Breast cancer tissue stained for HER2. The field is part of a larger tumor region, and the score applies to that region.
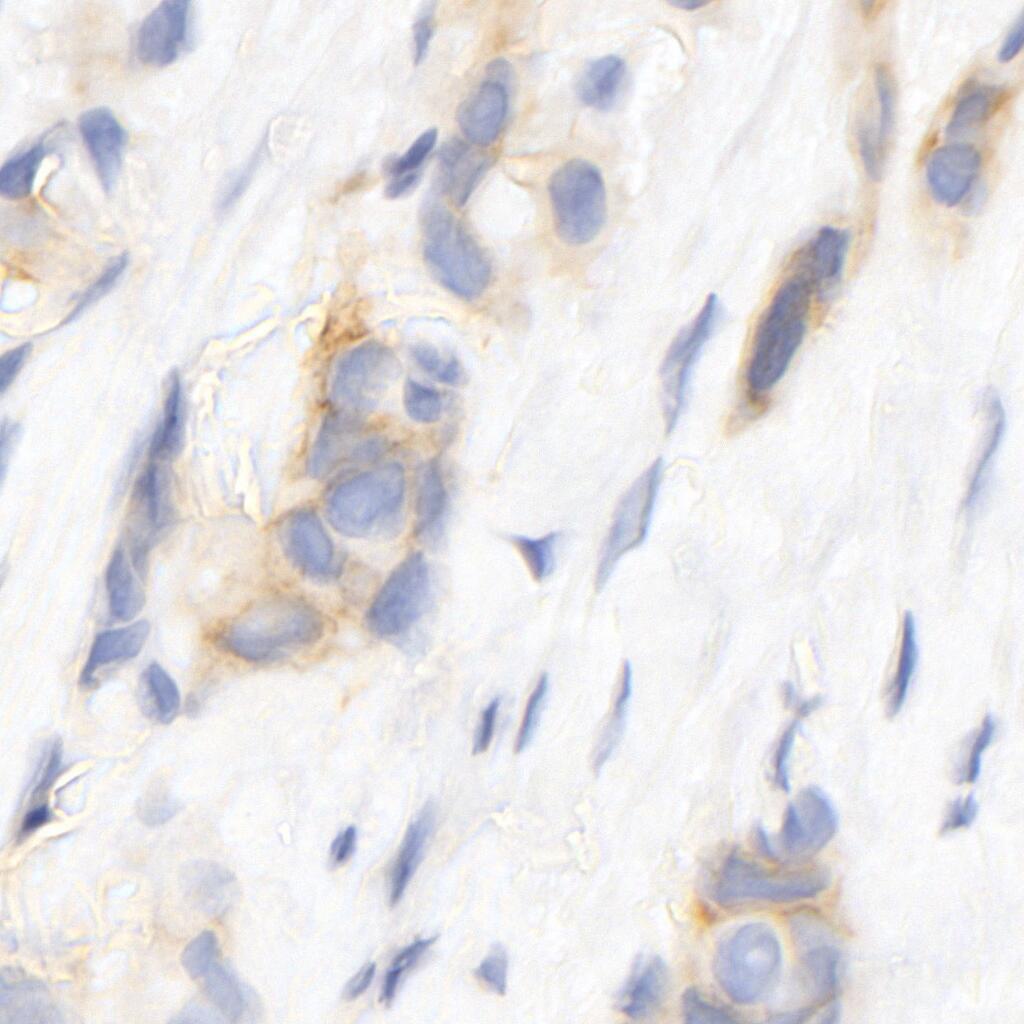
HER2 score of the region: 1+
Interpretation: negative